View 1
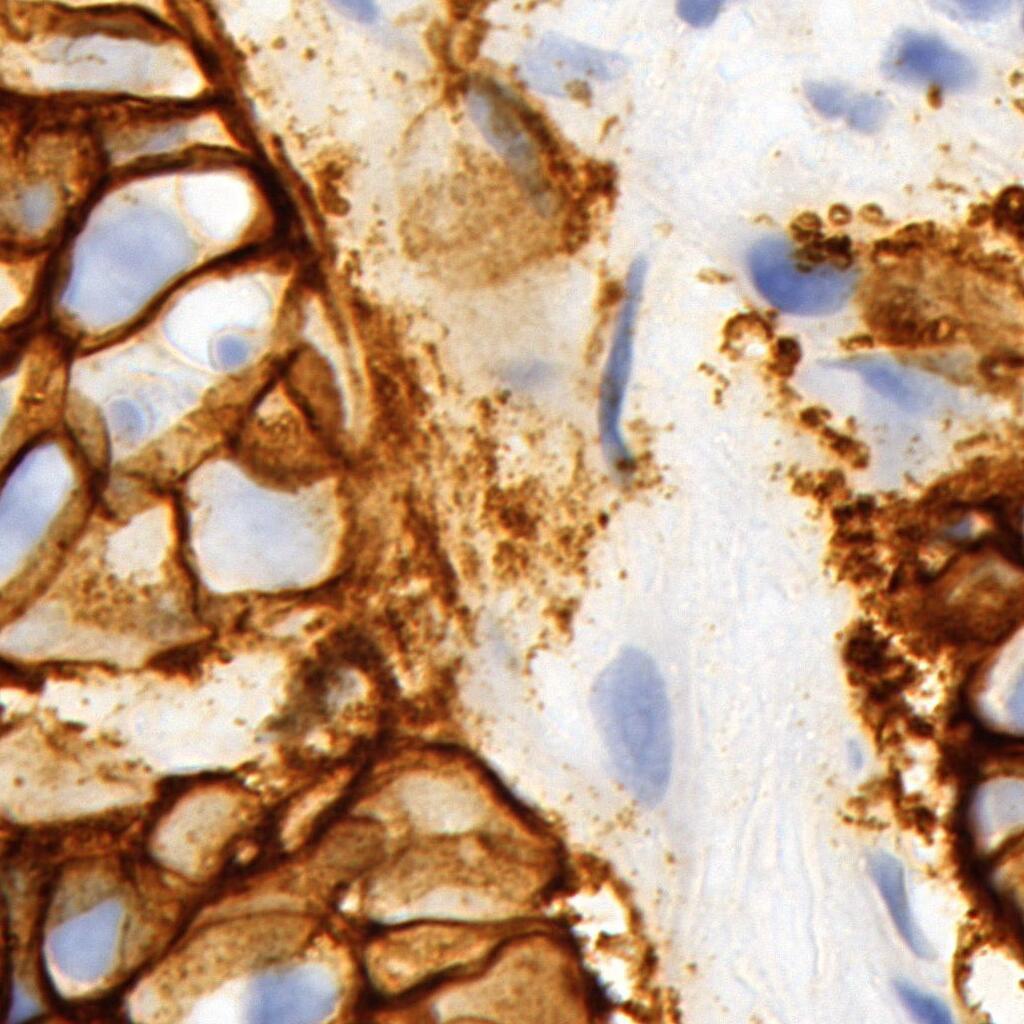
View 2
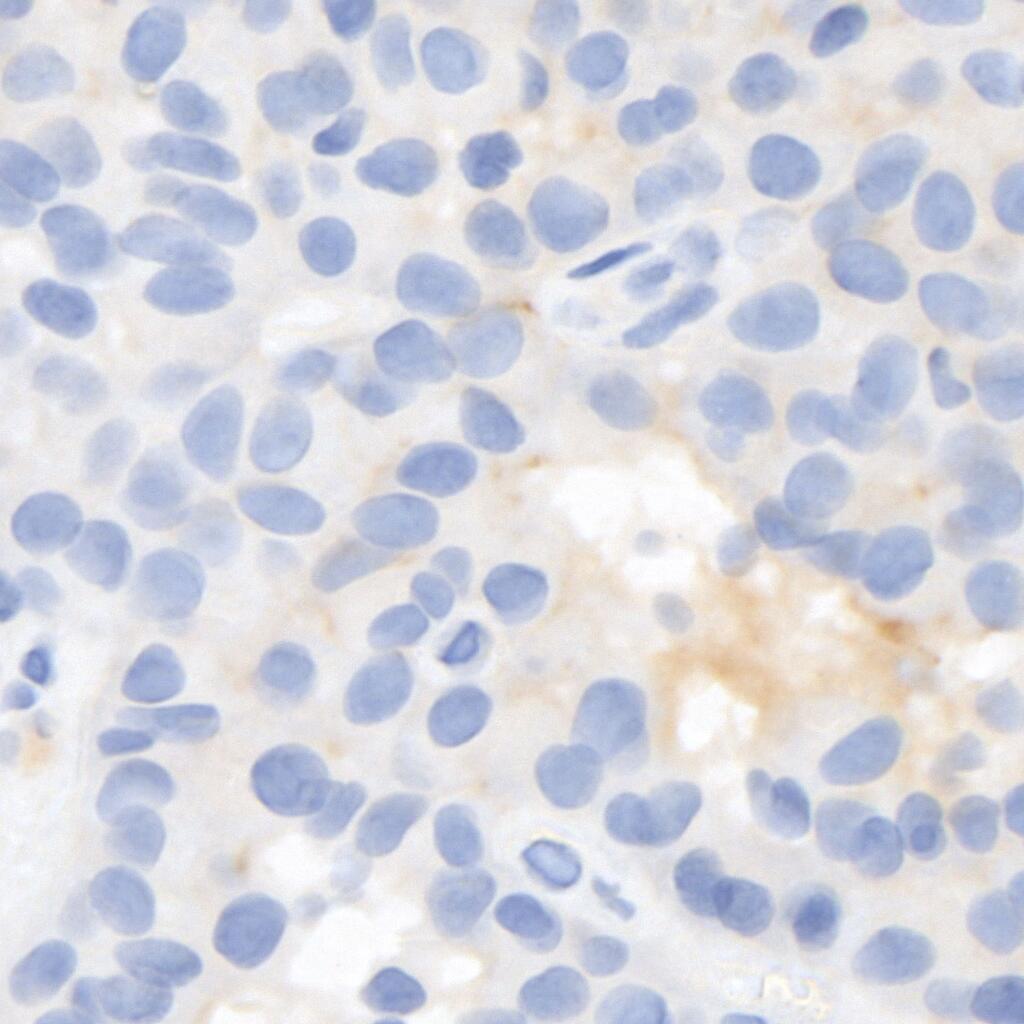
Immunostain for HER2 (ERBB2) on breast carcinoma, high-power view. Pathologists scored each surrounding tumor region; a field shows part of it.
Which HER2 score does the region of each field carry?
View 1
IHC score of the tumor region: 3+ (positive).
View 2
The region scores 0, which is negative.